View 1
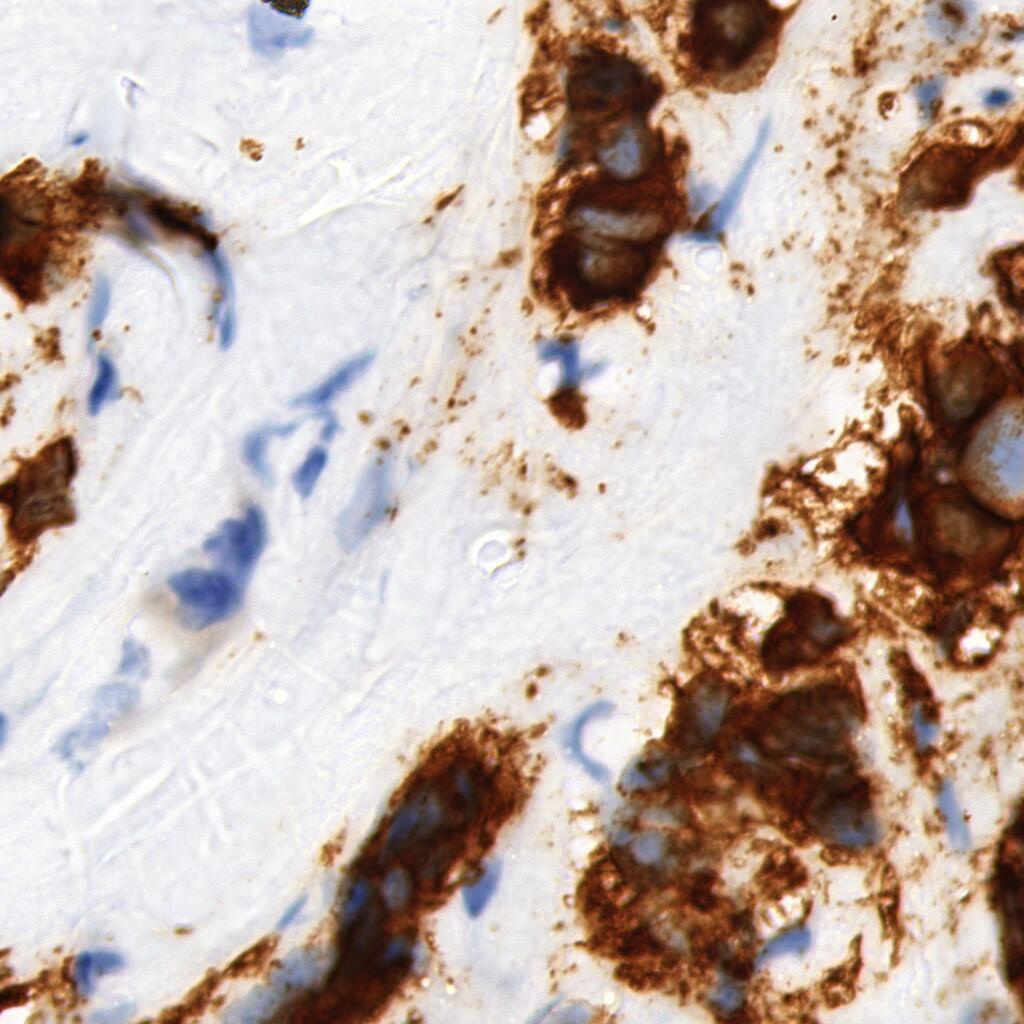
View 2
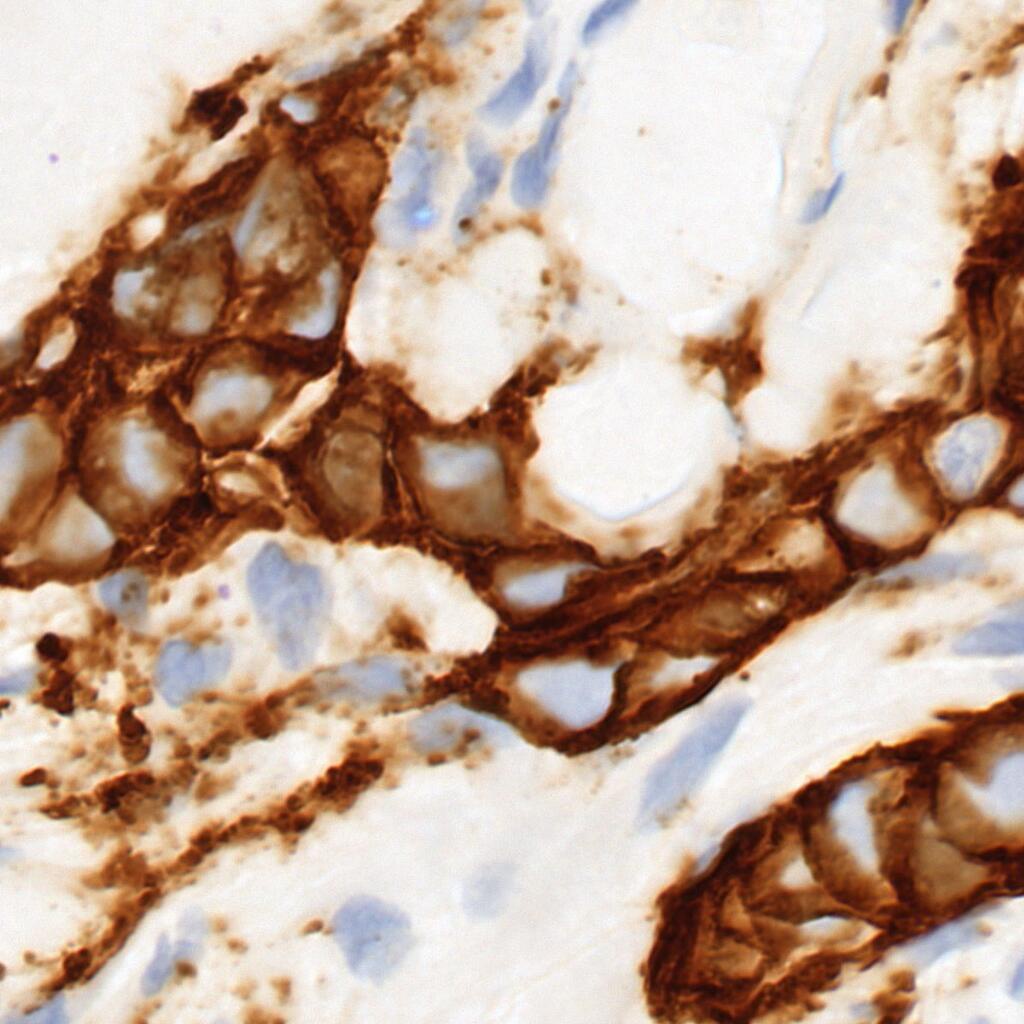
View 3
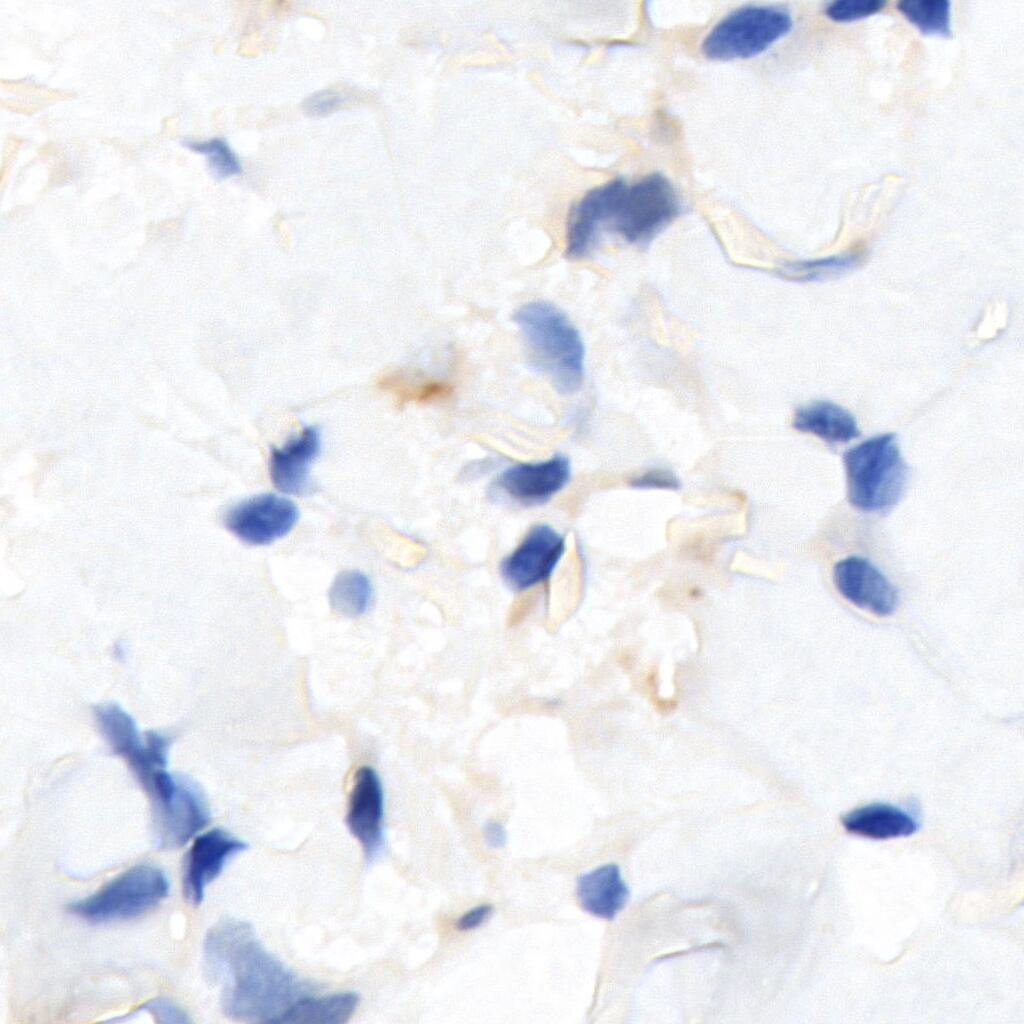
HER2 IHC of a breast tumor.
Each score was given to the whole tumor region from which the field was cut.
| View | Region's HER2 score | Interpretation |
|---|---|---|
| 1 | 3+ | positive |
| 2 | 3+ | positive |
| 3 | 0 | negative |